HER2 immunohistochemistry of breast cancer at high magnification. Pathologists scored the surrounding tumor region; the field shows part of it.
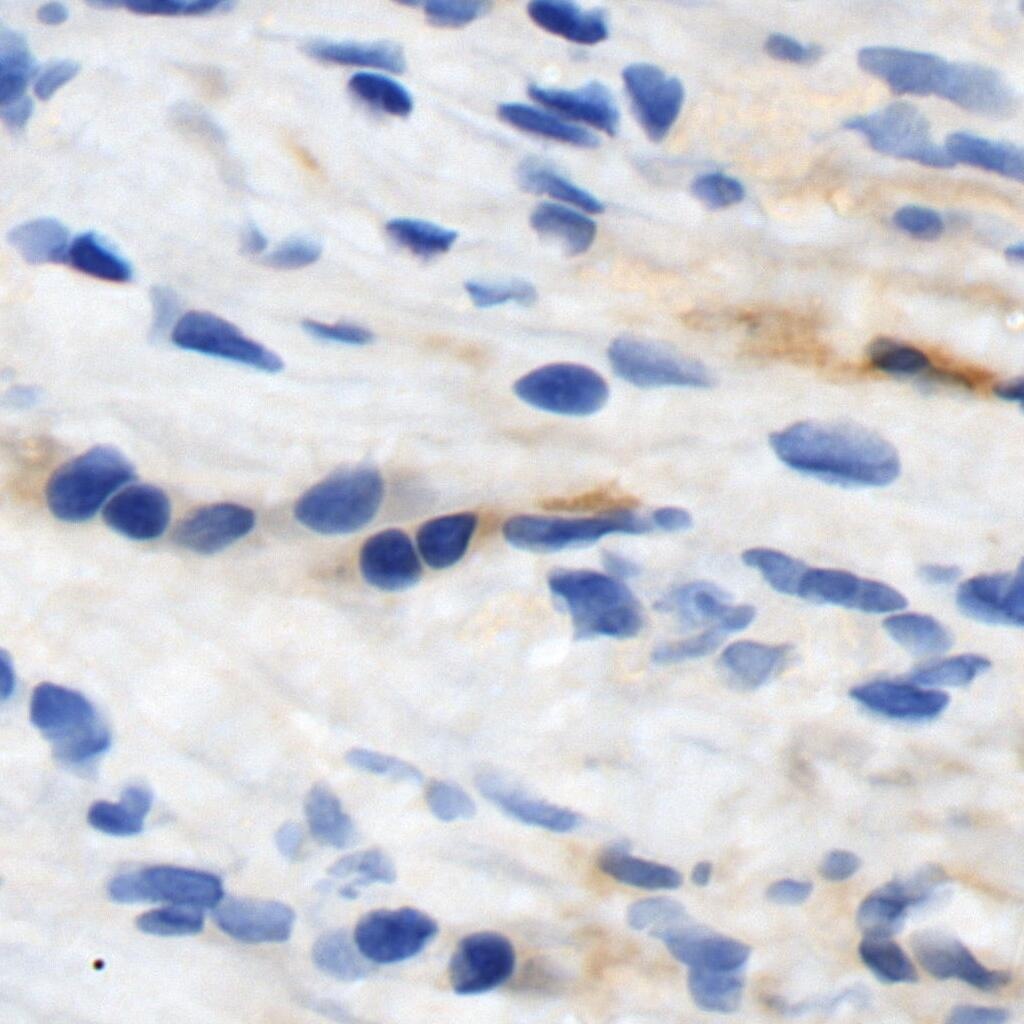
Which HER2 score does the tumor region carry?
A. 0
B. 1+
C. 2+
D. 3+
A. 0